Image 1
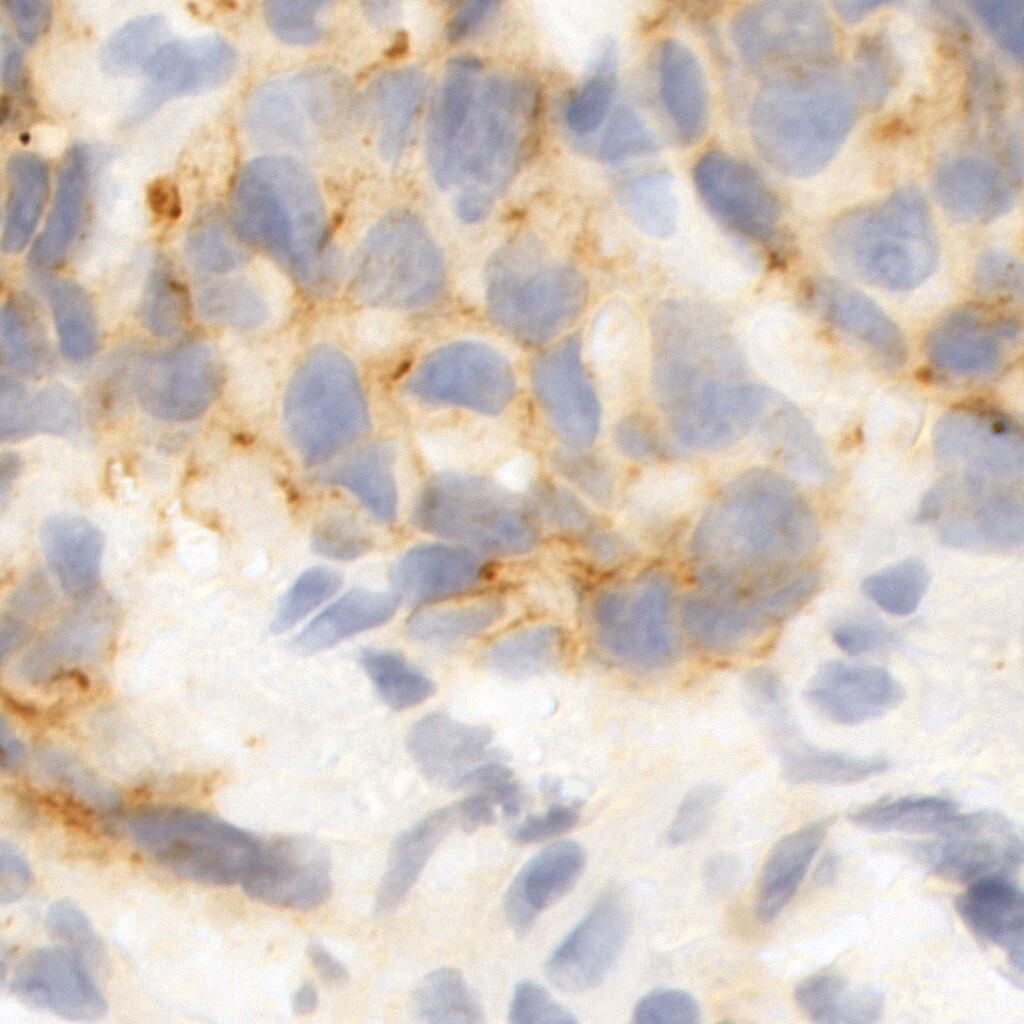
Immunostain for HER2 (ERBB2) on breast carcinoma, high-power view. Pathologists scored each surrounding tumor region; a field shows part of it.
Region's HER2 IHC score: 1+, negative. This score means faint or weak, incomplete membrane staining.
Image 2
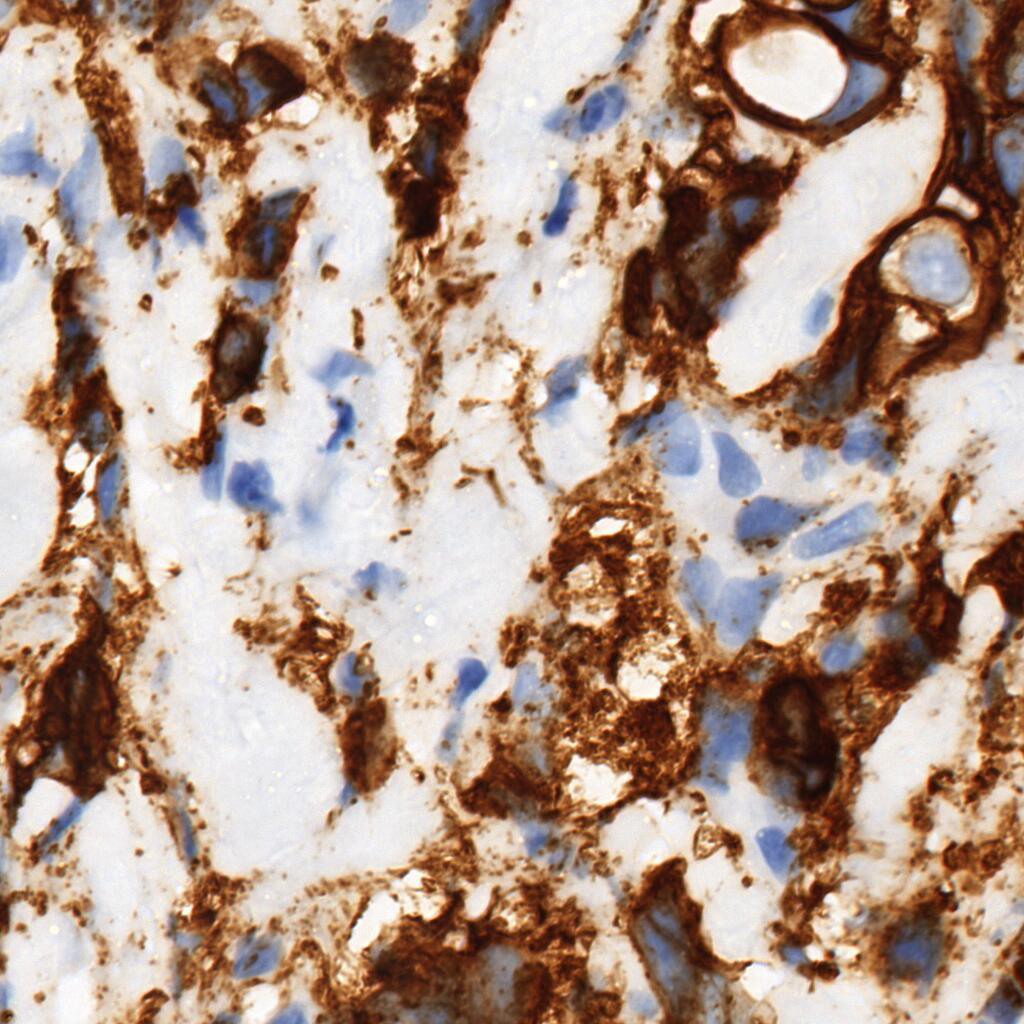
The region is positive for HER2 by immunohistochemistry (score 3+).
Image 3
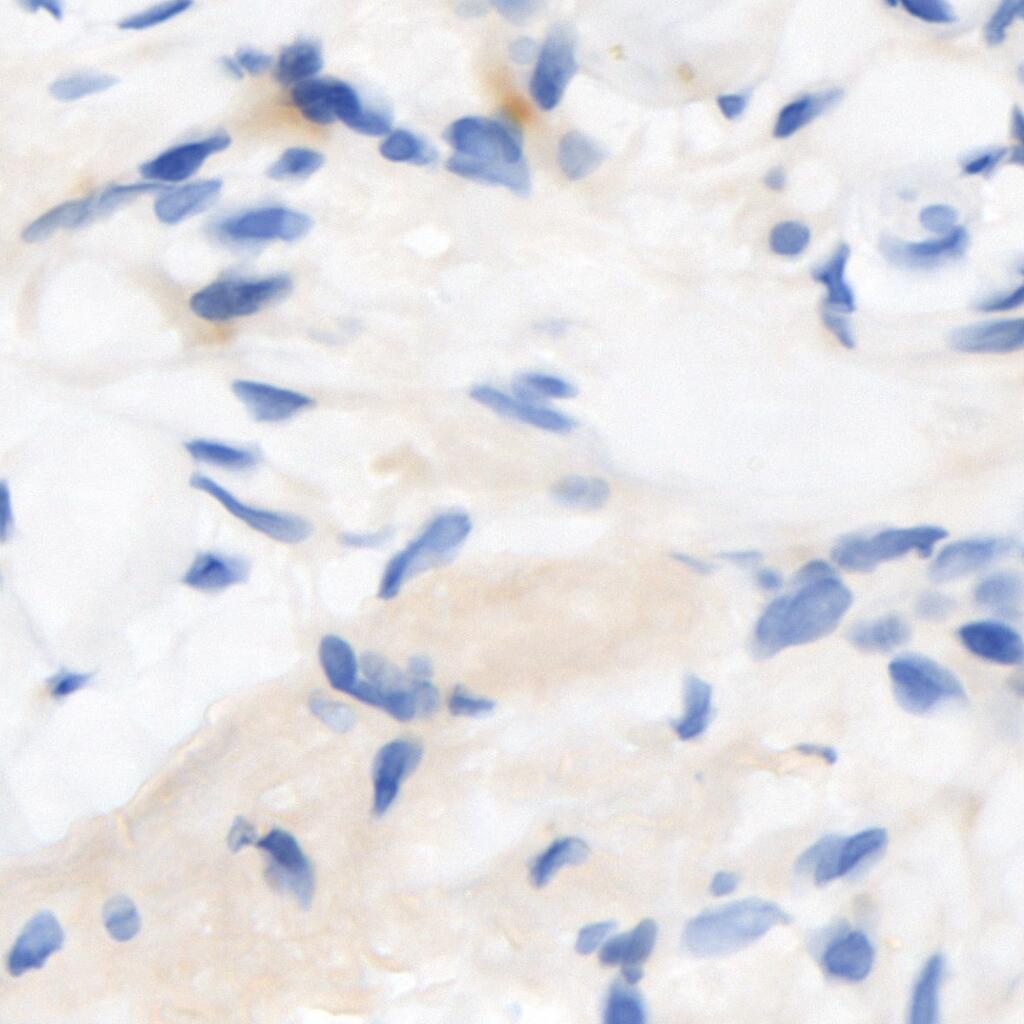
Region's HER2 IHC score: 0, negative.
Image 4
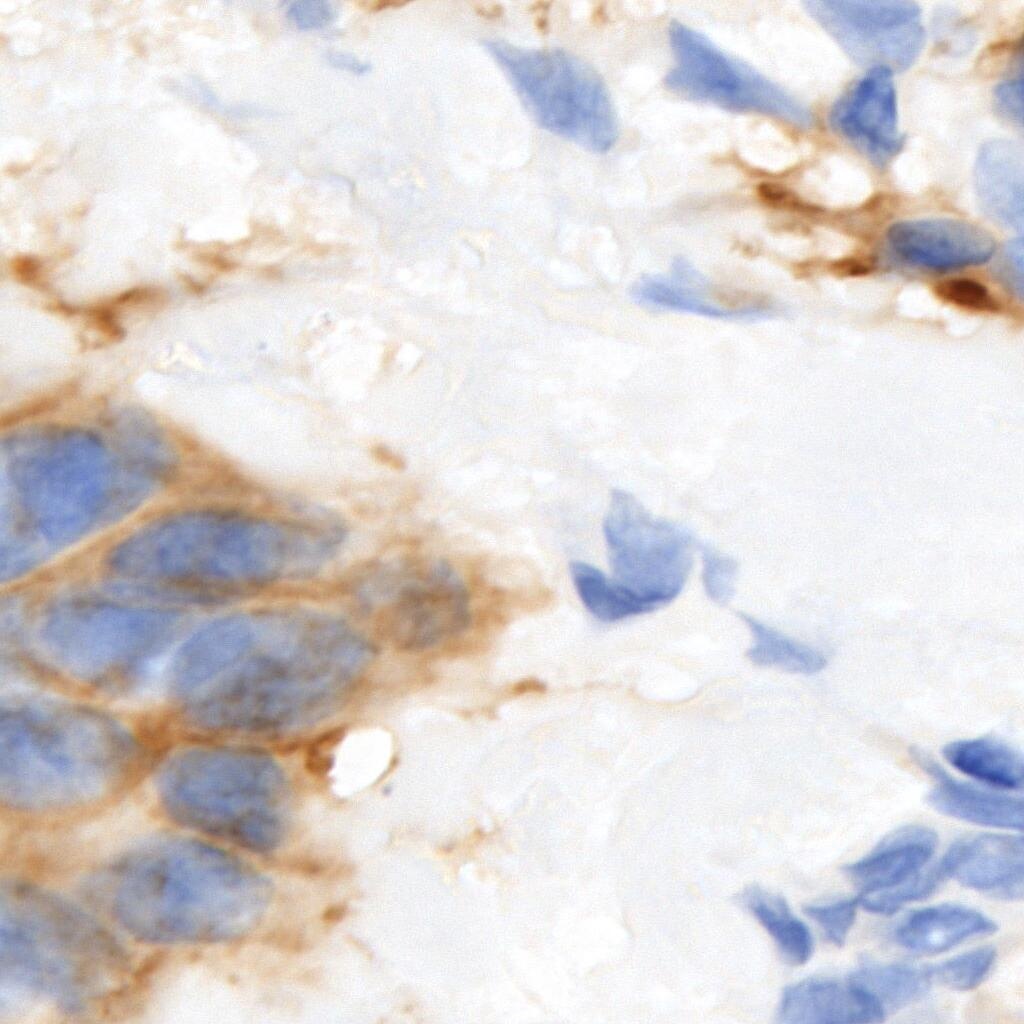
The region scores 2+, a score defined as weak to moderate circumferential membrane staining in over 10% of tumor cells. The result is equivocal.